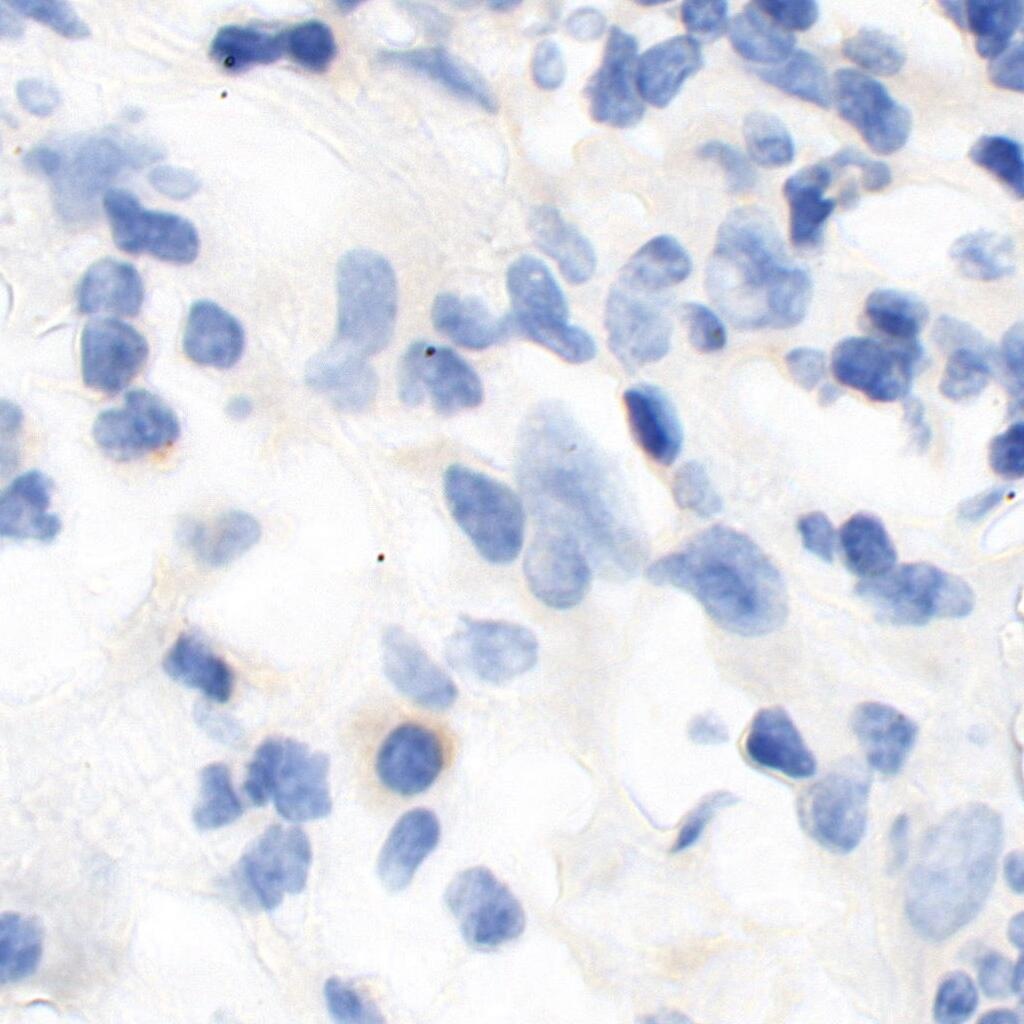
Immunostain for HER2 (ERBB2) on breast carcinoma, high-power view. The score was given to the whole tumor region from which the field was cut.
The region scores 0, which is negative.